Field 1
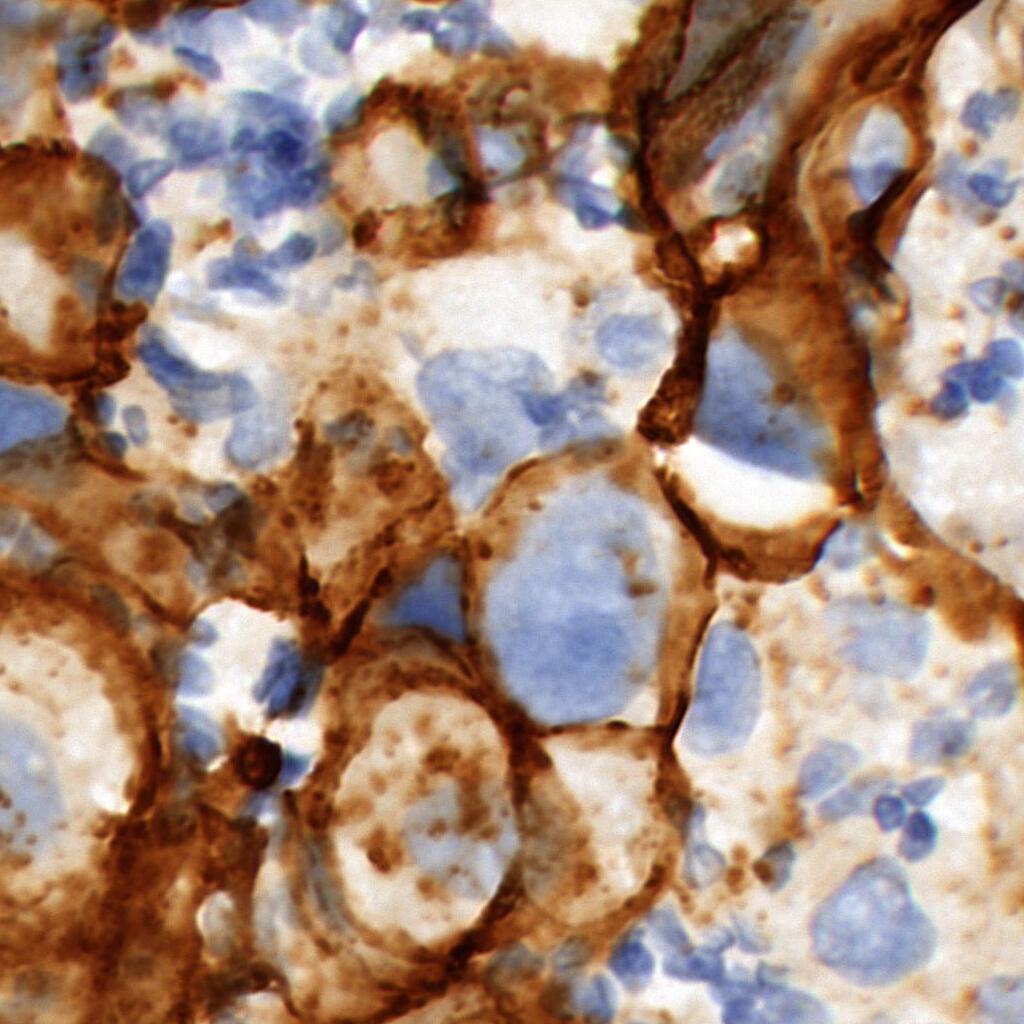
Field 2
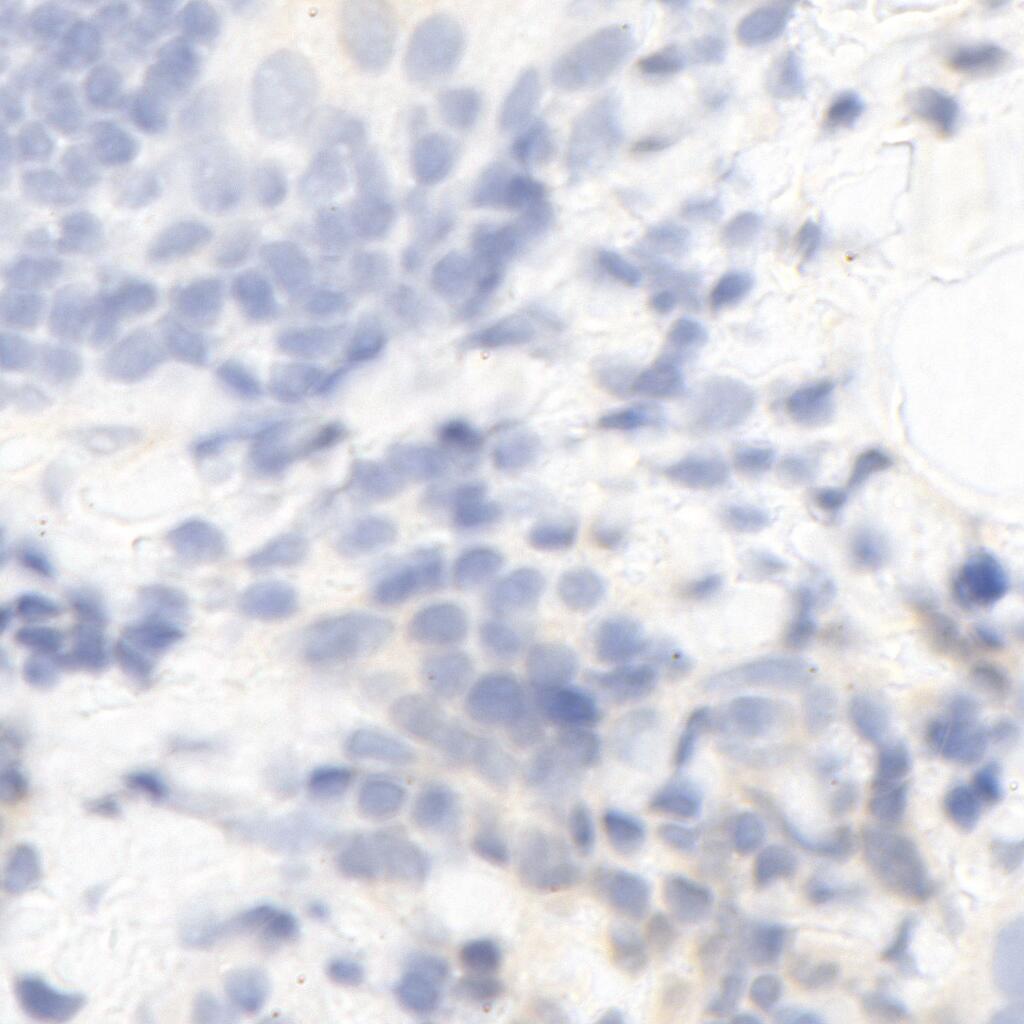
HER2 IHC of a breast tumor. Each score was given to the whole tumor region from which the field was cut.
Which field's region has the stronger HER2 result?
The region of Field 1 (3+) scores higher than the region of Field 2 (0).
Field 1: positive.
Field 2: negative.